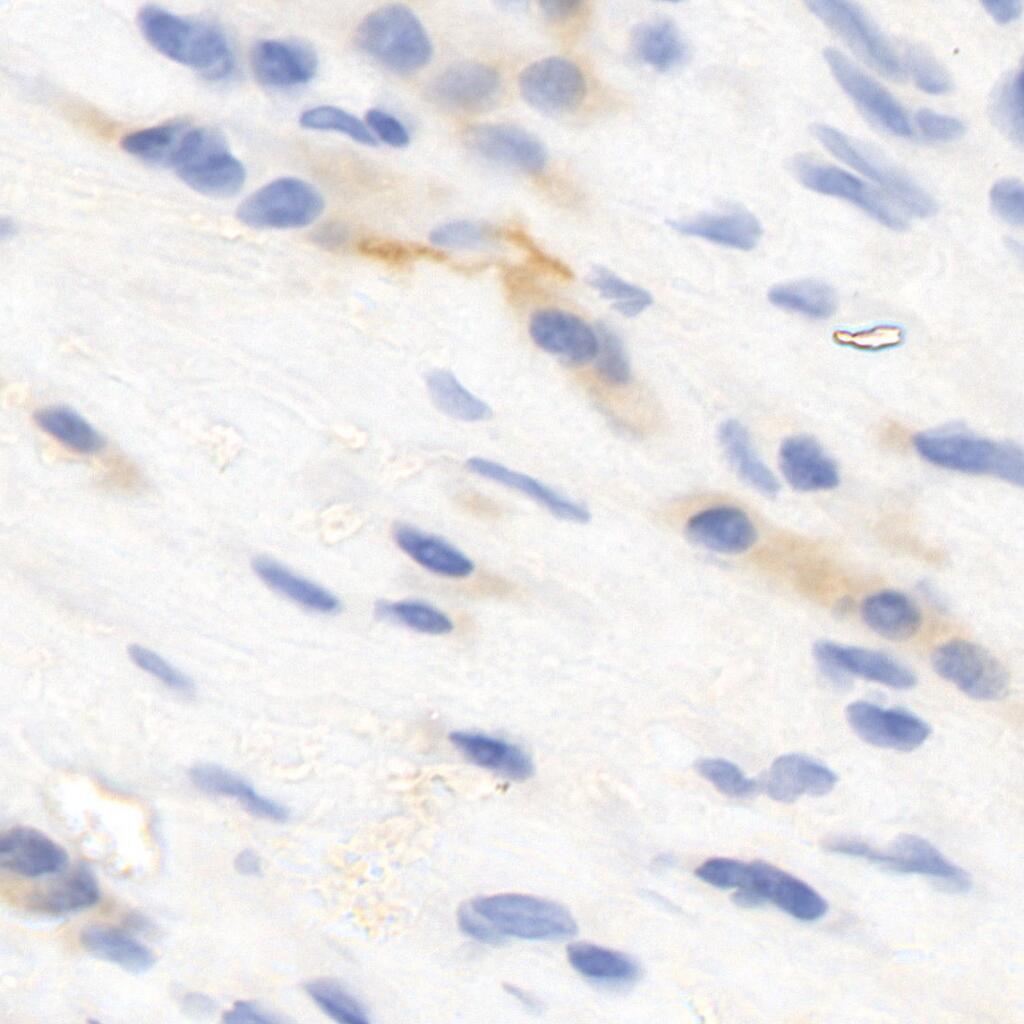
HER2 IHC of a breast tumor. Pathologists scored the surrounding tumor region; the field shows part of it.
The region scores 0, which is negative.